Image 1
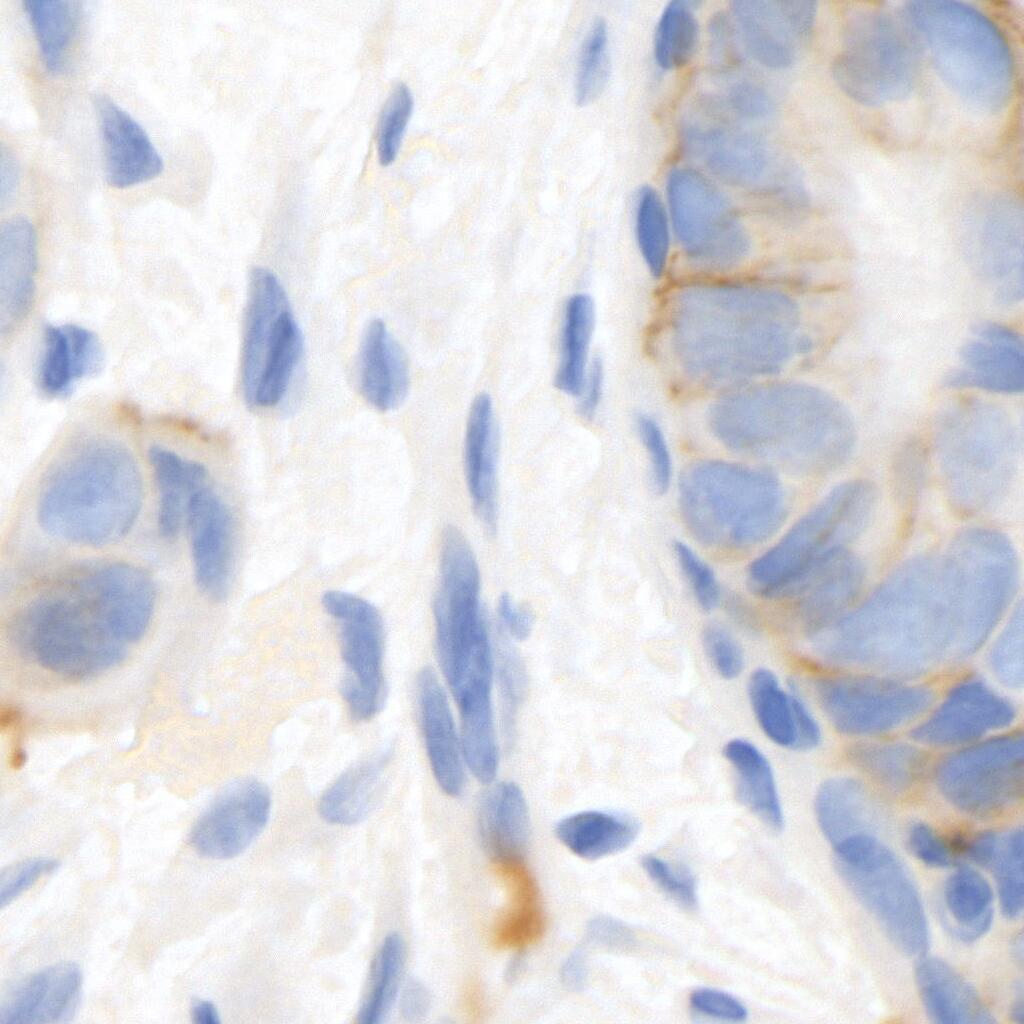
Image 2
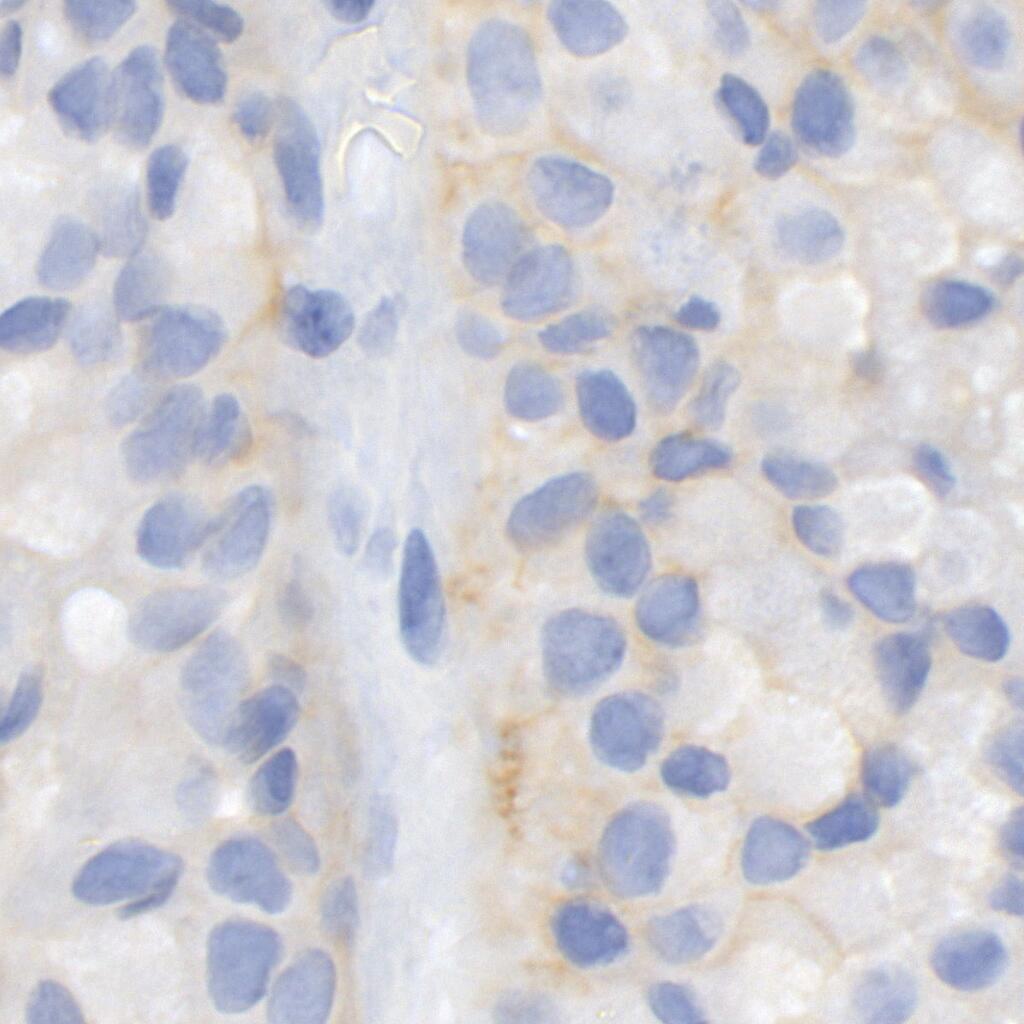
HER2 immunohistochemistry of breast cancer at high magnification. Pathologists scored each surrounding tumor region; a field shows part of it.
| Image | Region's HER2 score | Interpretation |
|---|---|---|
| 1 | 1+ | negative |
| 2 | 0 | negative |